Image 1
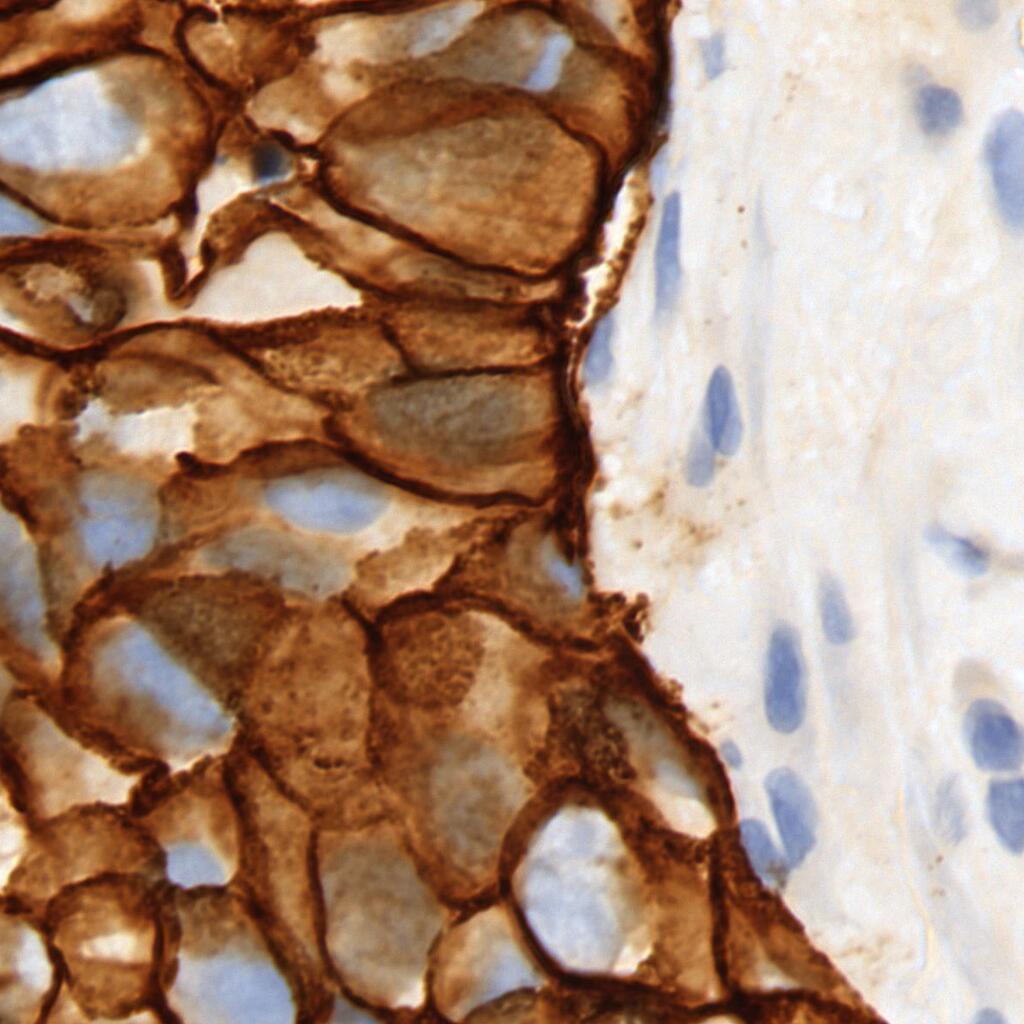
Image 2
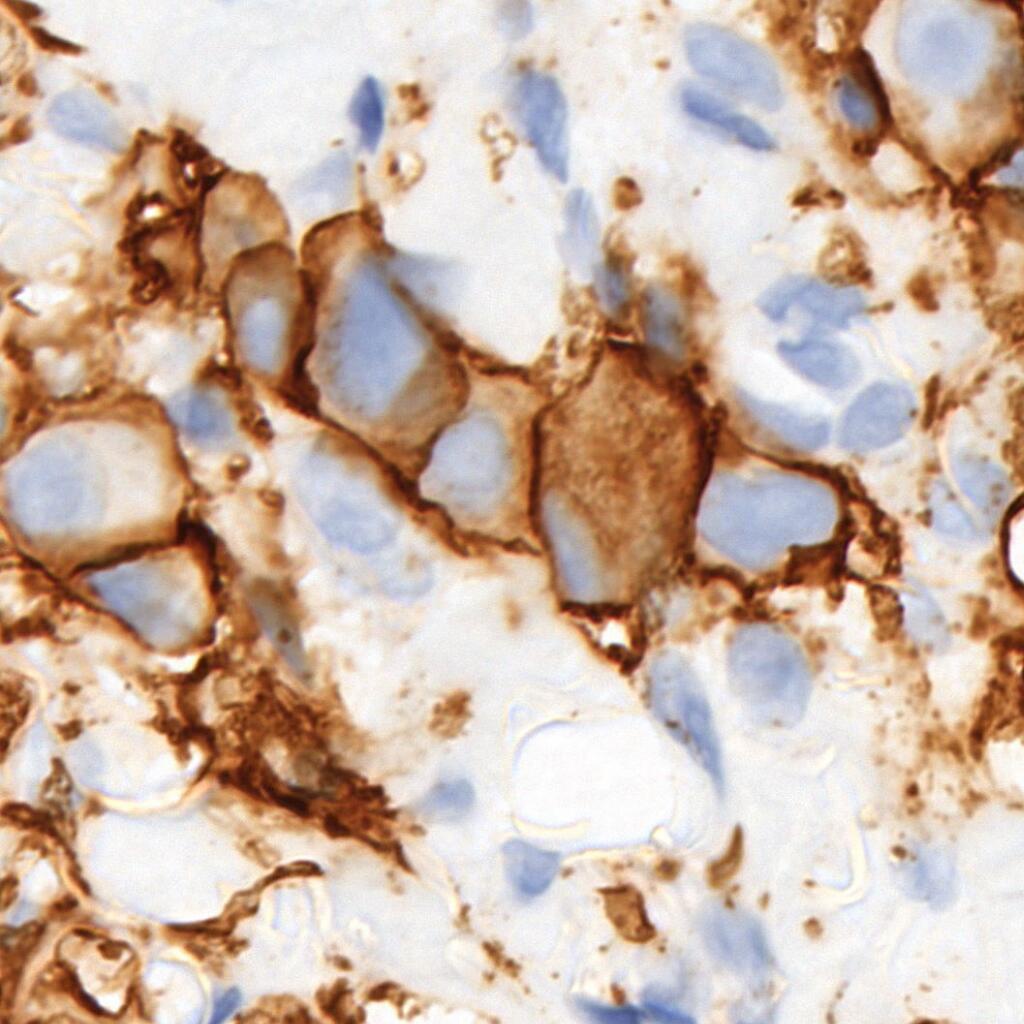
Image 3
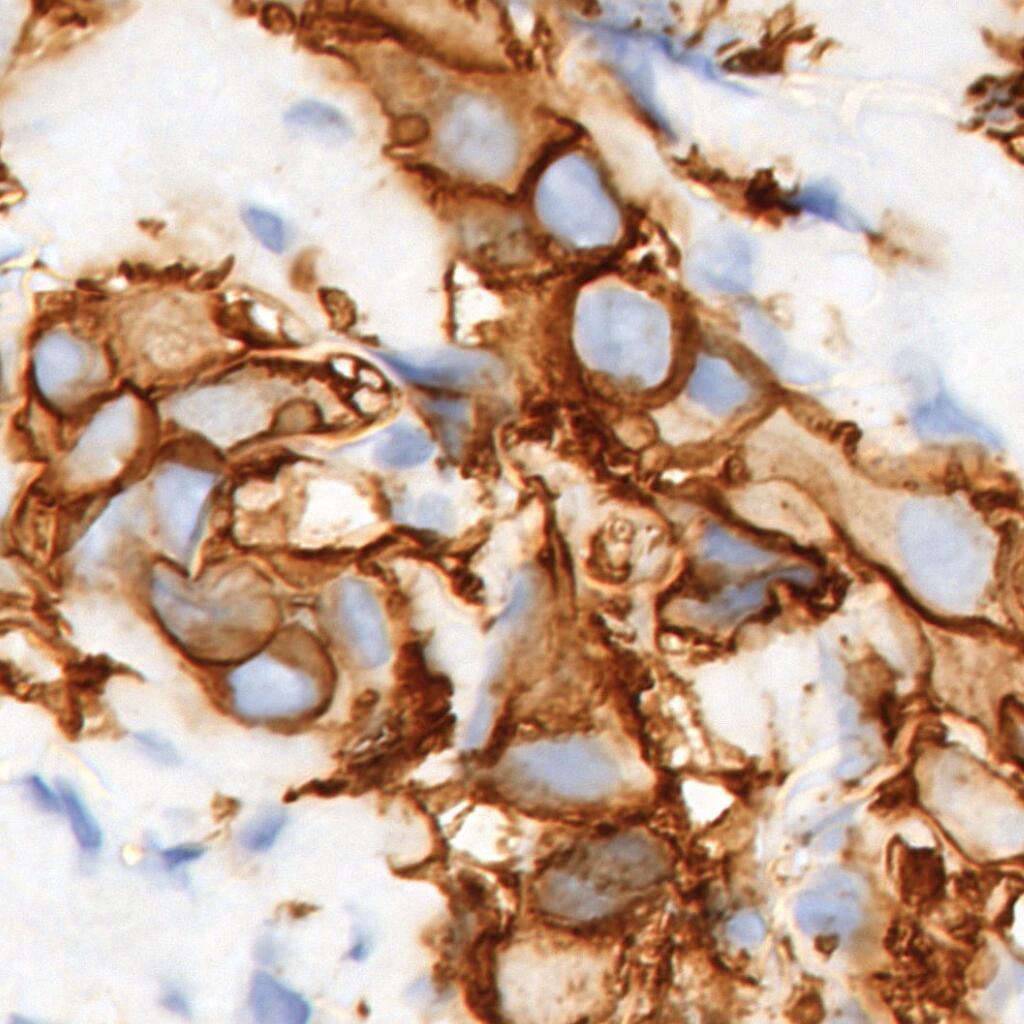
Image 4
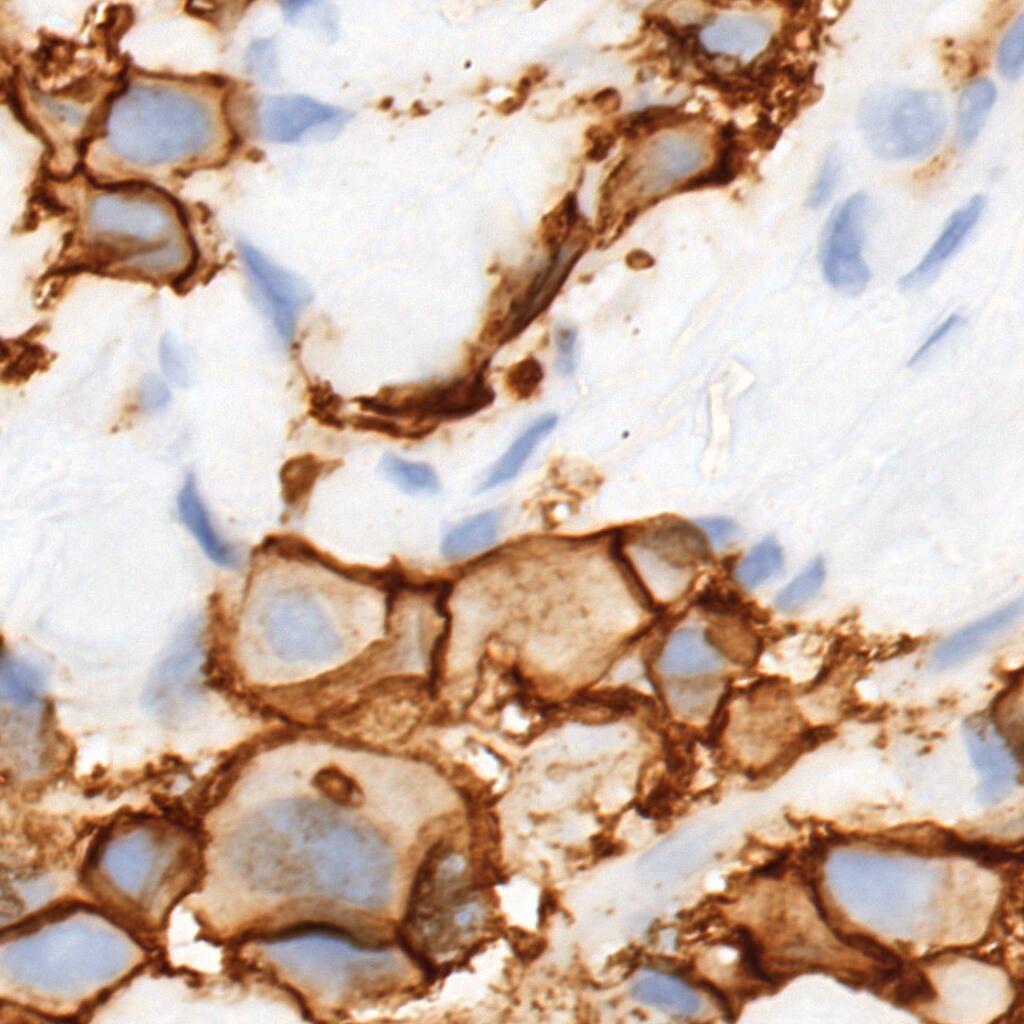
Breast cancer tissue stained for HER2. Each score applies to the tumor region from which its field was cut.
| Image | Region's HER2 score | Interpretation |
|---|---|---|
| 1 | 3+ | positive |
| 2 | 3+ | positive |
| 3 | 3+ | positive |
| 4 | 3+ | positive |